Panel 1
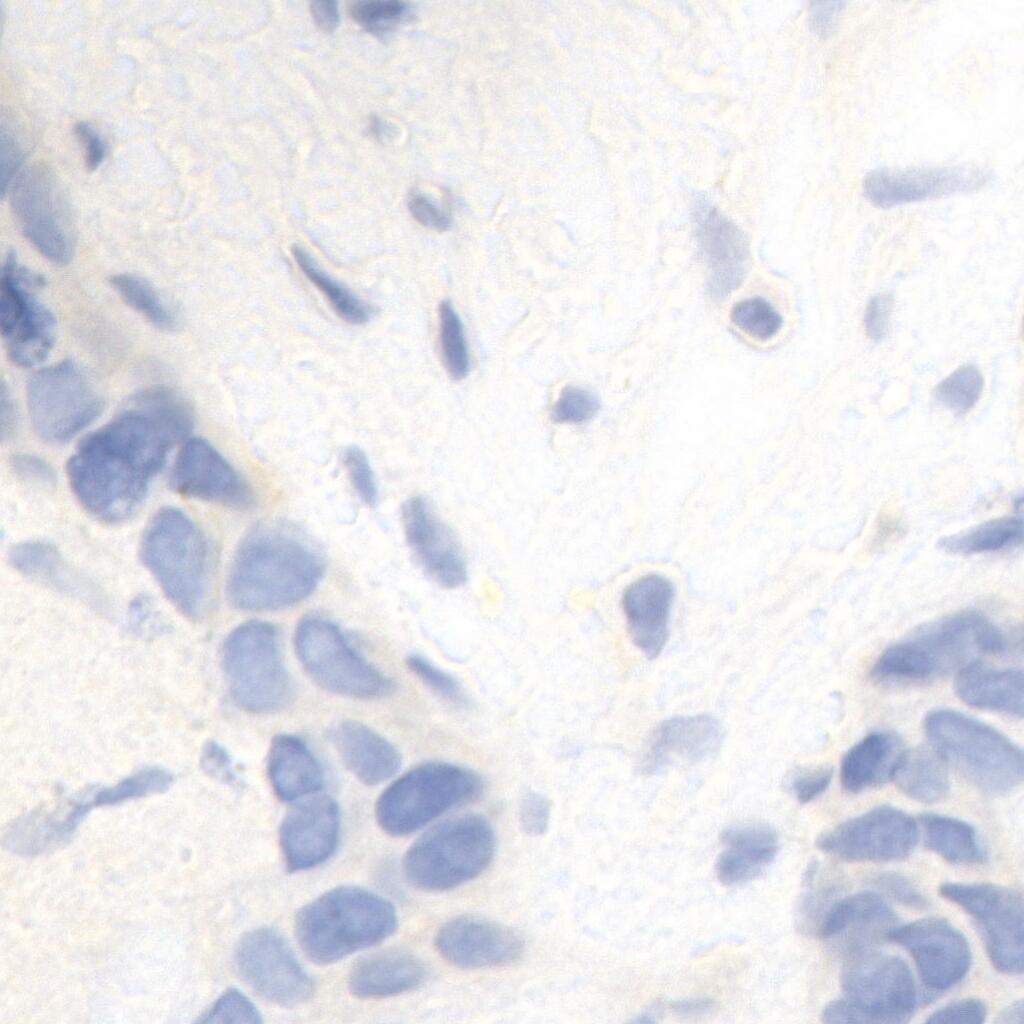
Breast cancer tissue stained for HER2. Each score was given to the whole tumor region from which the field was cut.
{"region_her2_score": "0", "interpretation": "negative"}
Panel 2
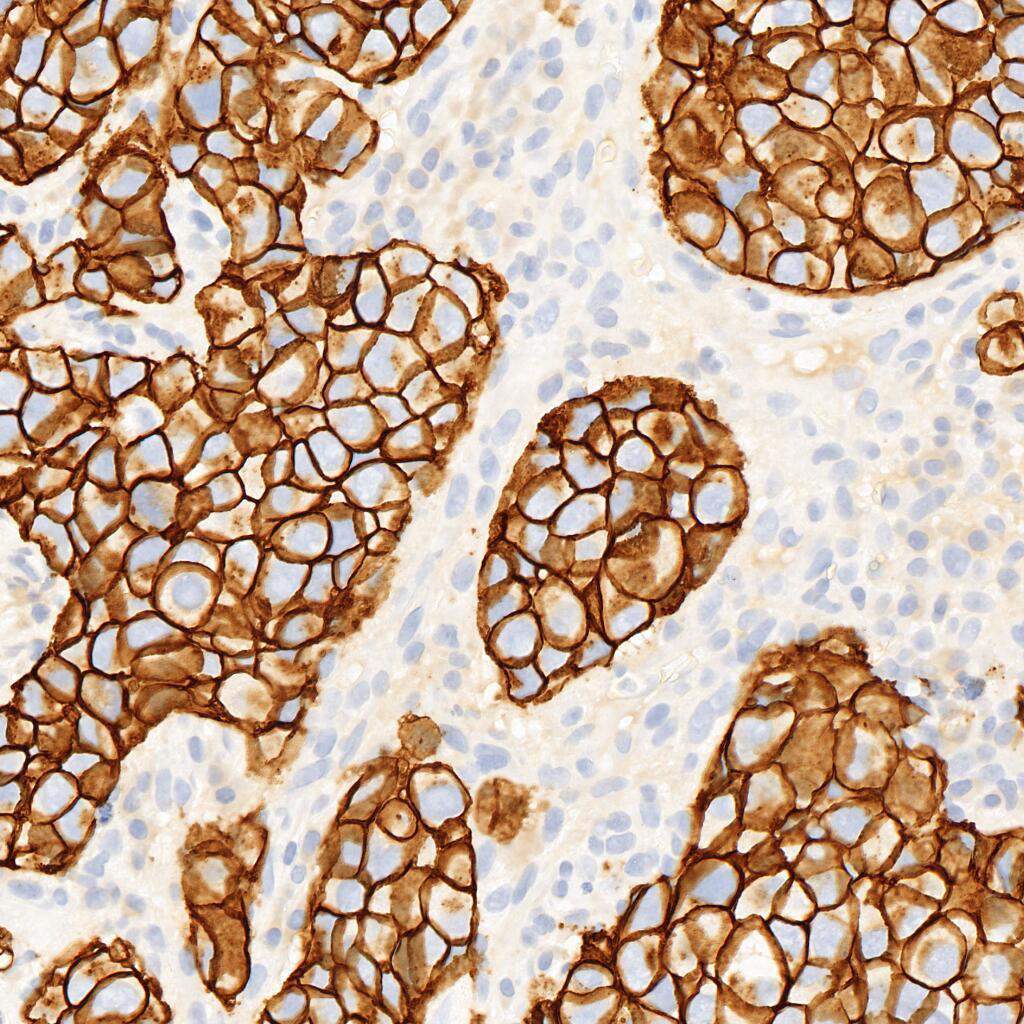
{"region_her2_score": "3+", "interpretation": "positive"}
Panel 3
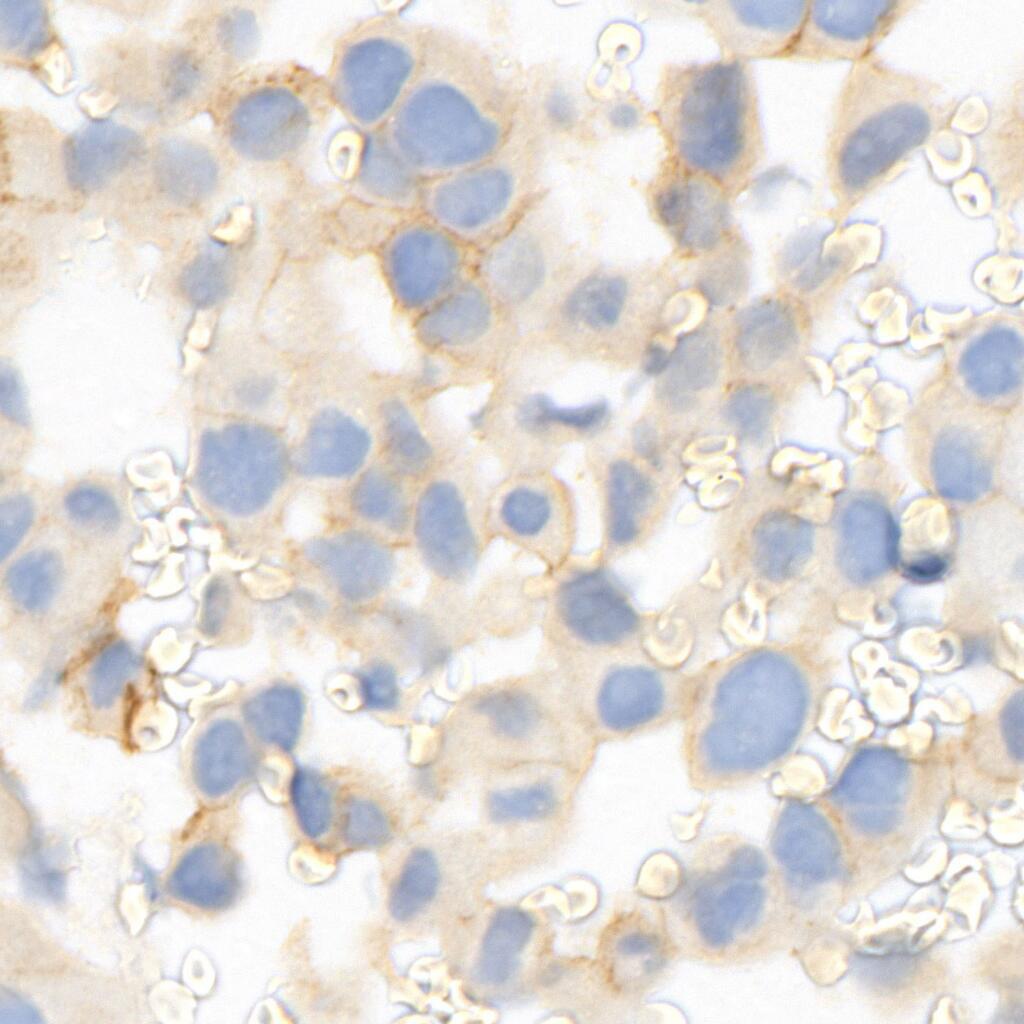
{"region_her2_score": "1+", "interpretation": "negative"}